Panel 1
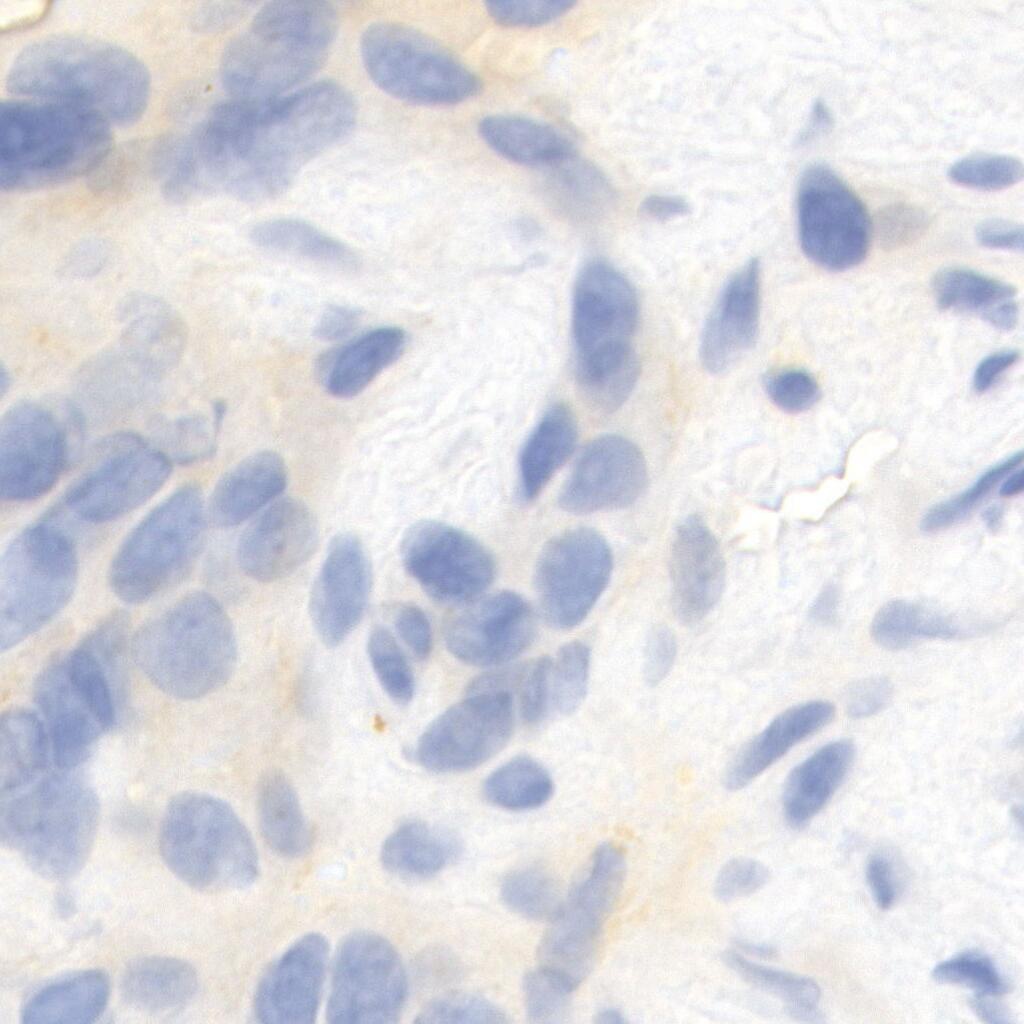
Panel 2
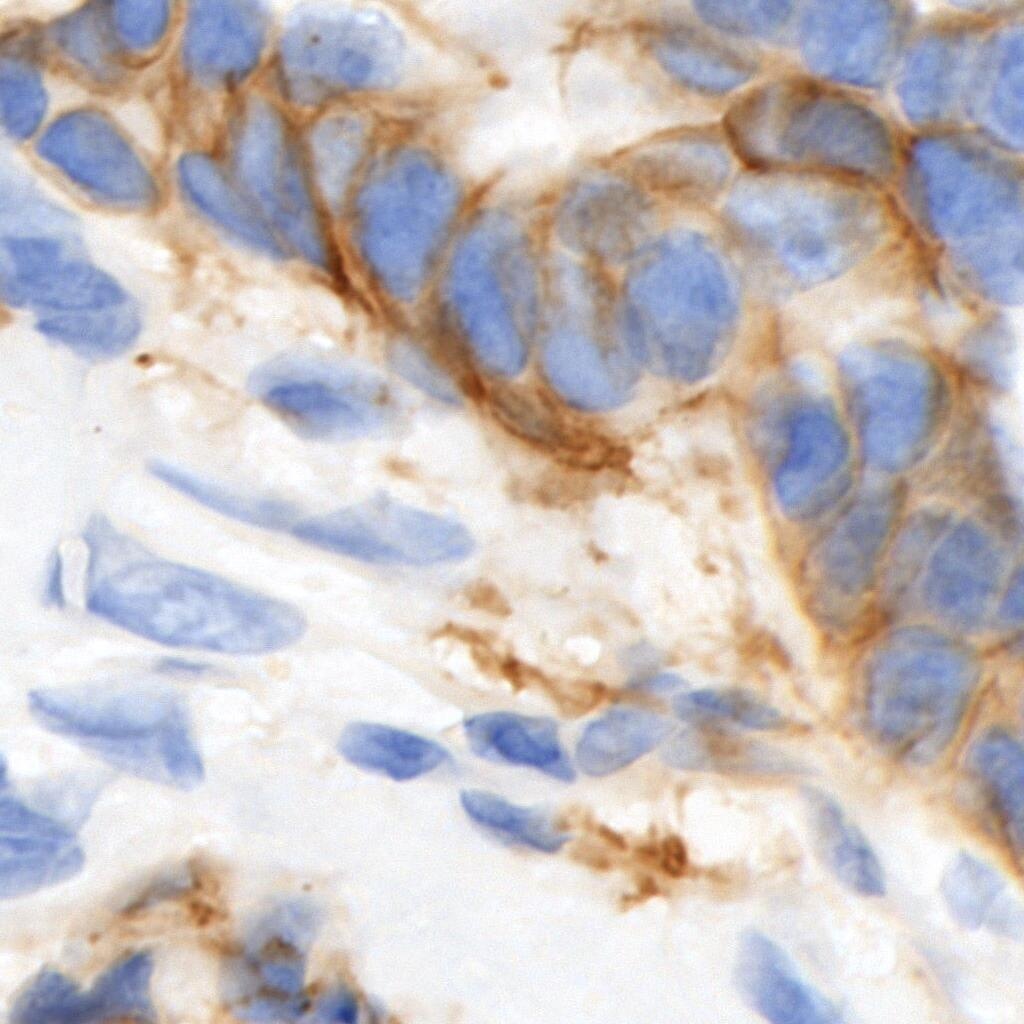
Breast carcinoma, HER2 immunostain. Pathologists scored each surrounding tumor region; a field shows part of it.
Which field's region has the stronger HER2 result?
The region of Panel 2 (2+) scores higher than the region of Panel 1 (0).
Panel 1: negative.
Panel 2: equivocal.